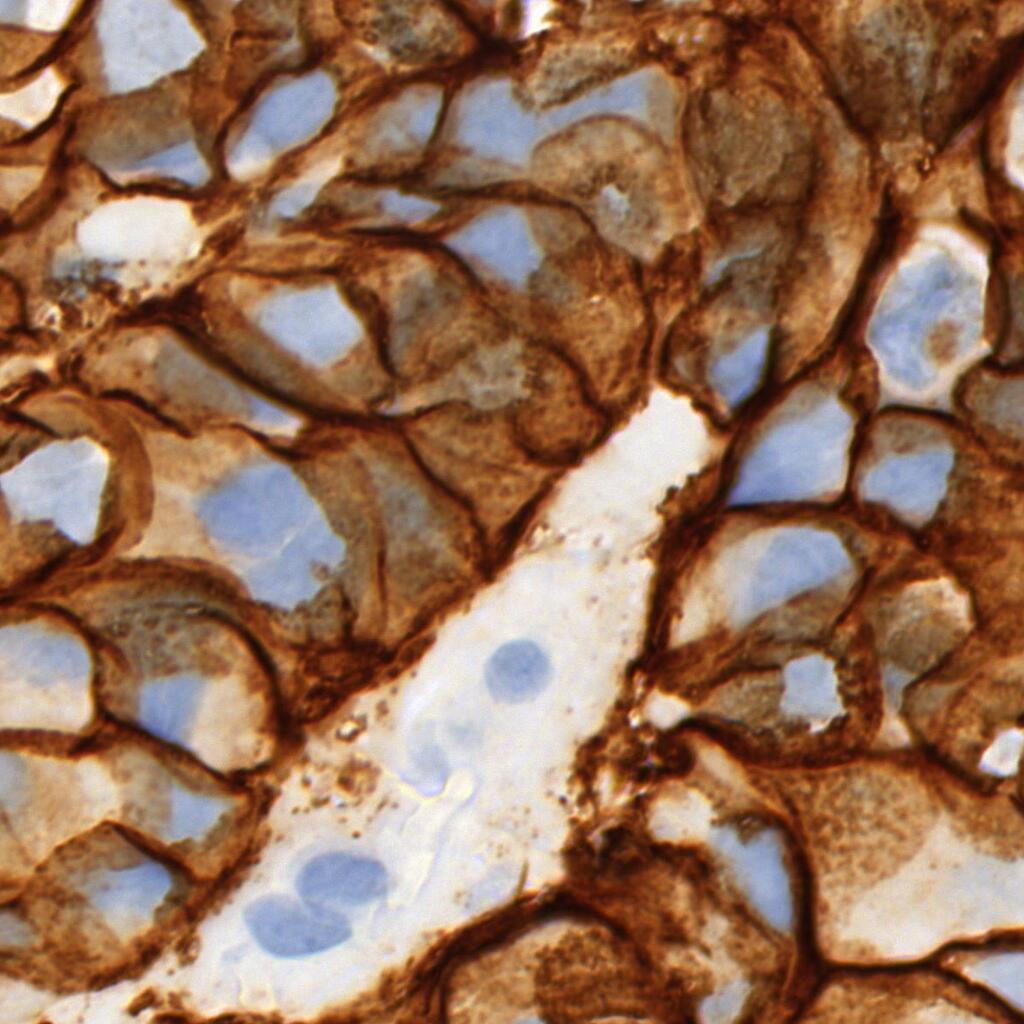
Breast cancer tissue stained for HER2.
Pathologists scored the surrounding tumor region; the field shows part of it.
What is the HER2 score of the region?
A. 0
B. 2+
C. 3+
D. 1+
C. 3+